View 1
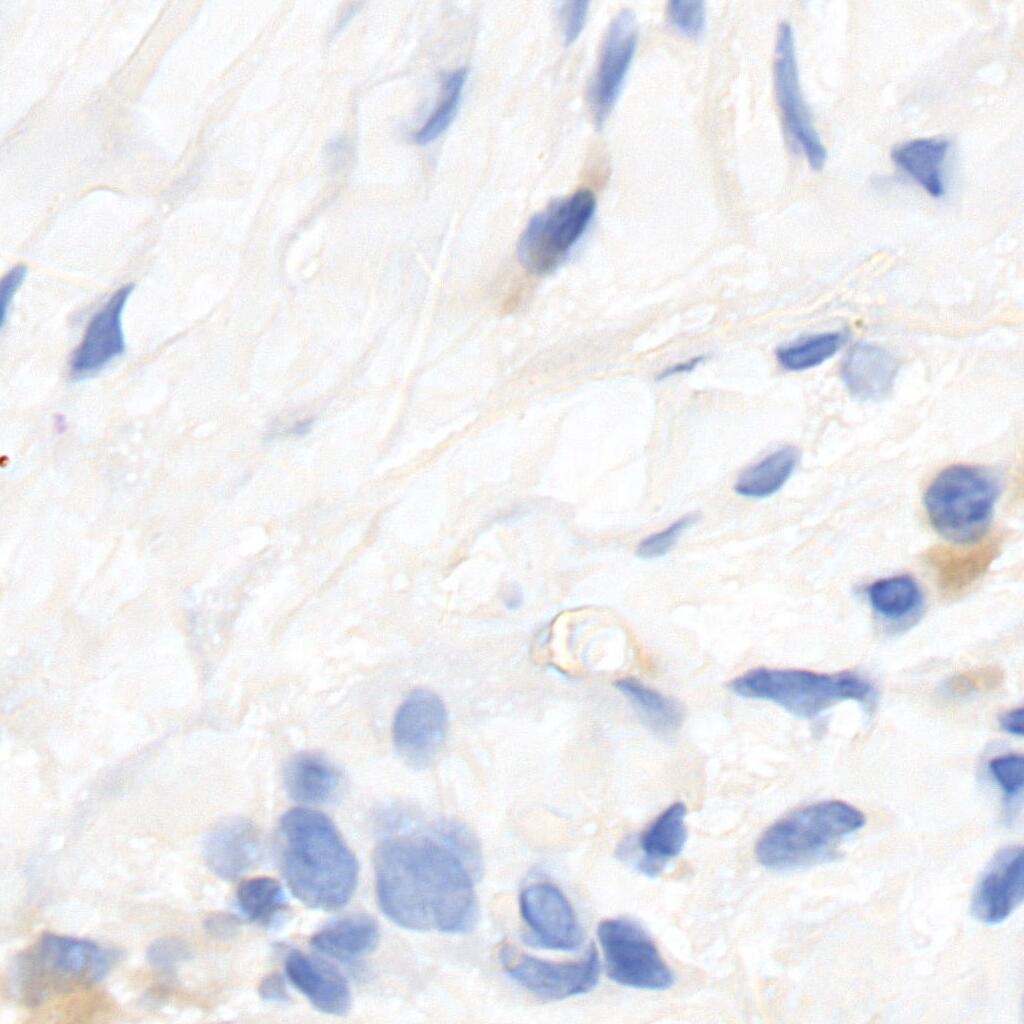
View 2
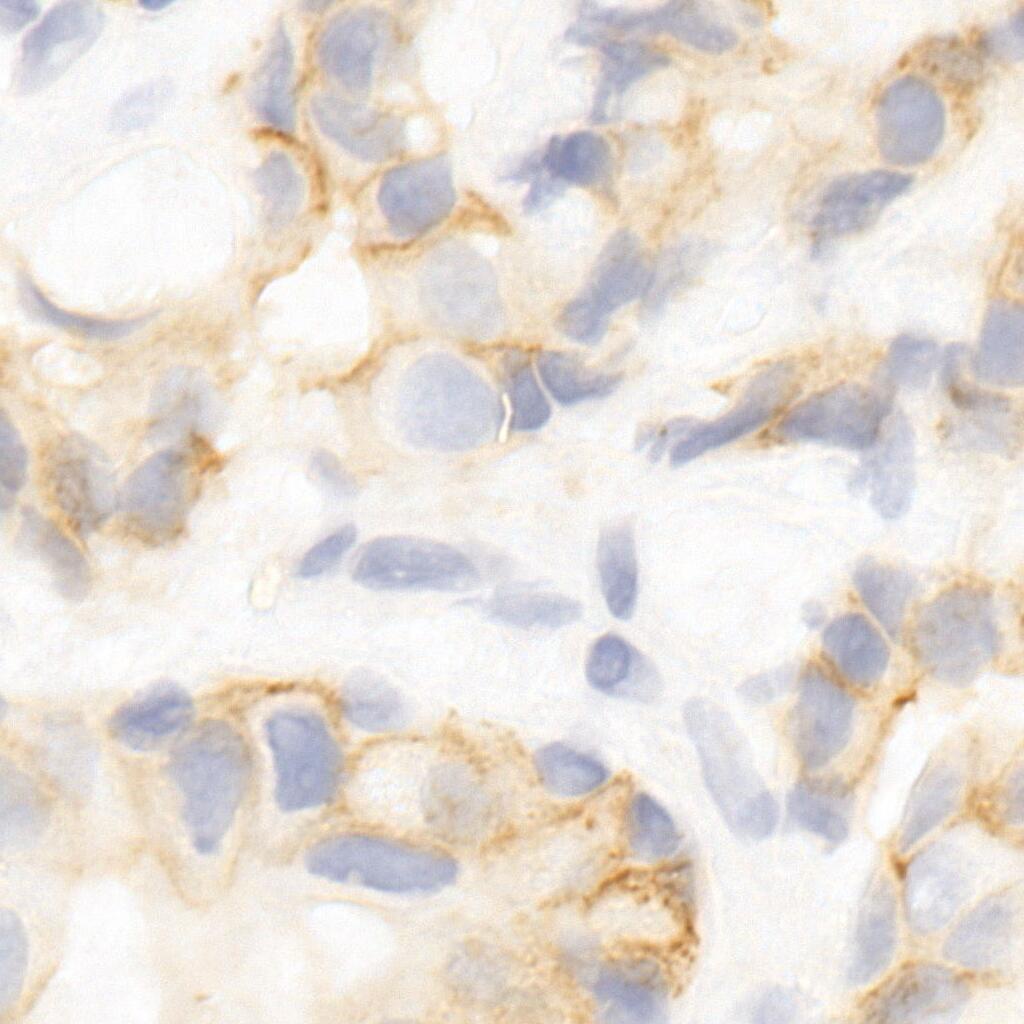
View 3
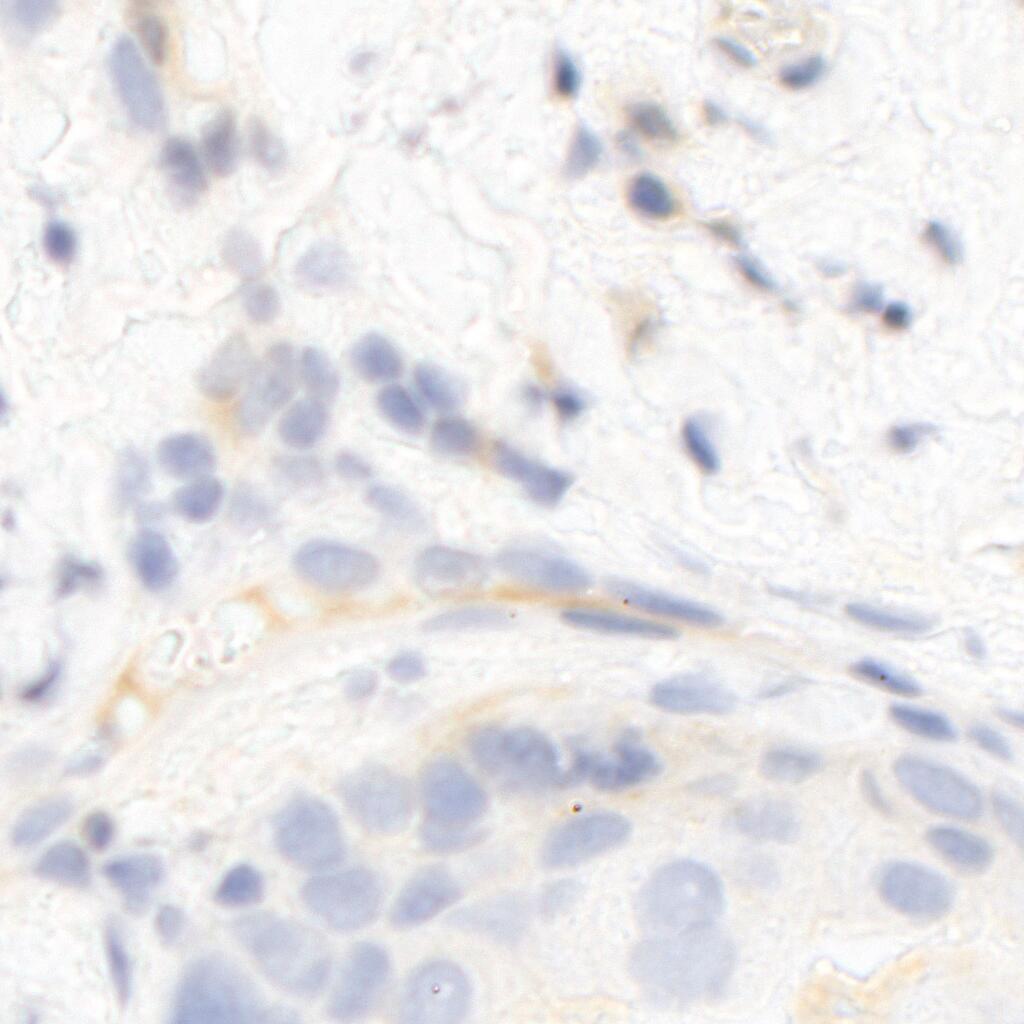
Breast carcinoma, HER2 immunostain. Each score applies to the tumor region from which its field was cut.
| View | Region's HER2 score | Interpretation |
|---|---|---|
| 1 | 0 | negative |
| 2 | 1+ | negative |
| 3 | 0 | negative |